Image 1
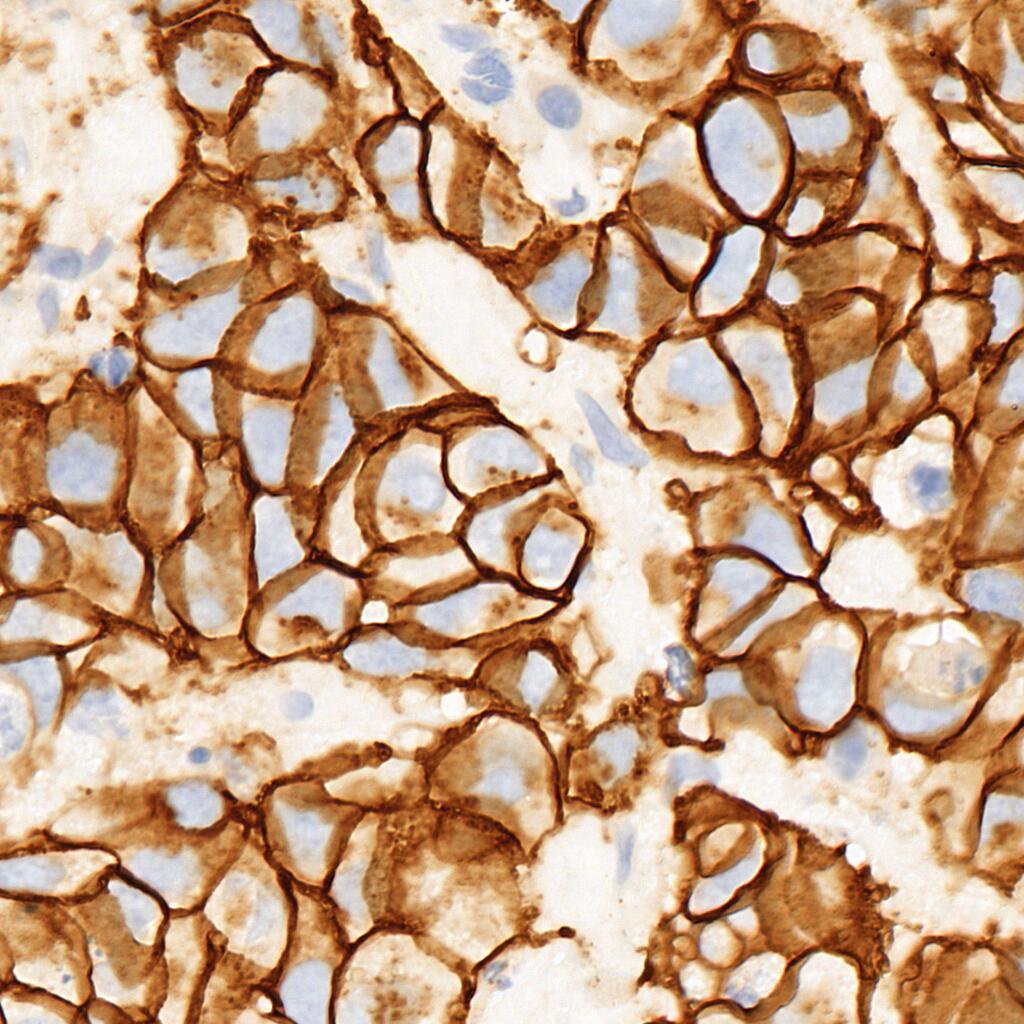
Breast carcinoma, HER2 immunostain.
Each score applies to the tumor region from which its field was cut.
{"region_her2_score": "3+", "interpretation": "positive"}
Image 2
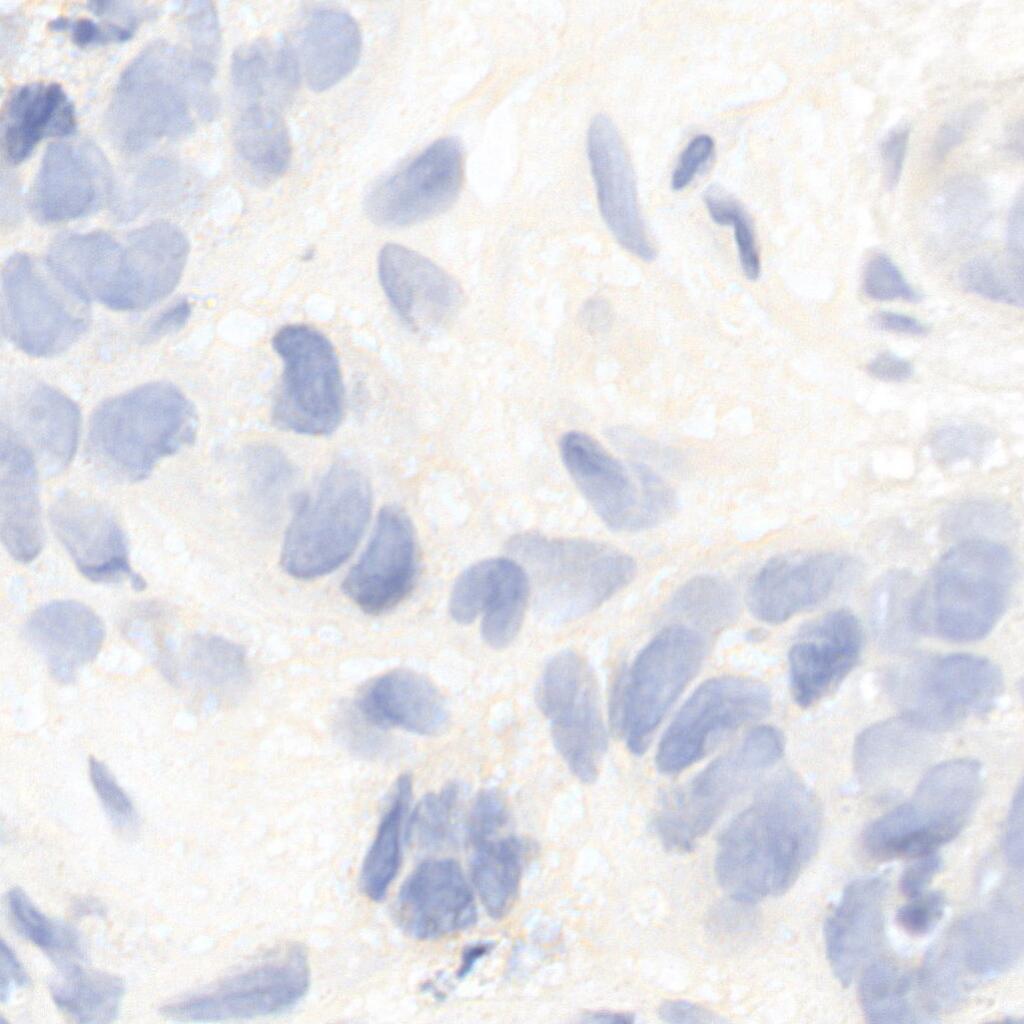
{"region_her2_ihc_score": "0", "interpretation": "negative"}
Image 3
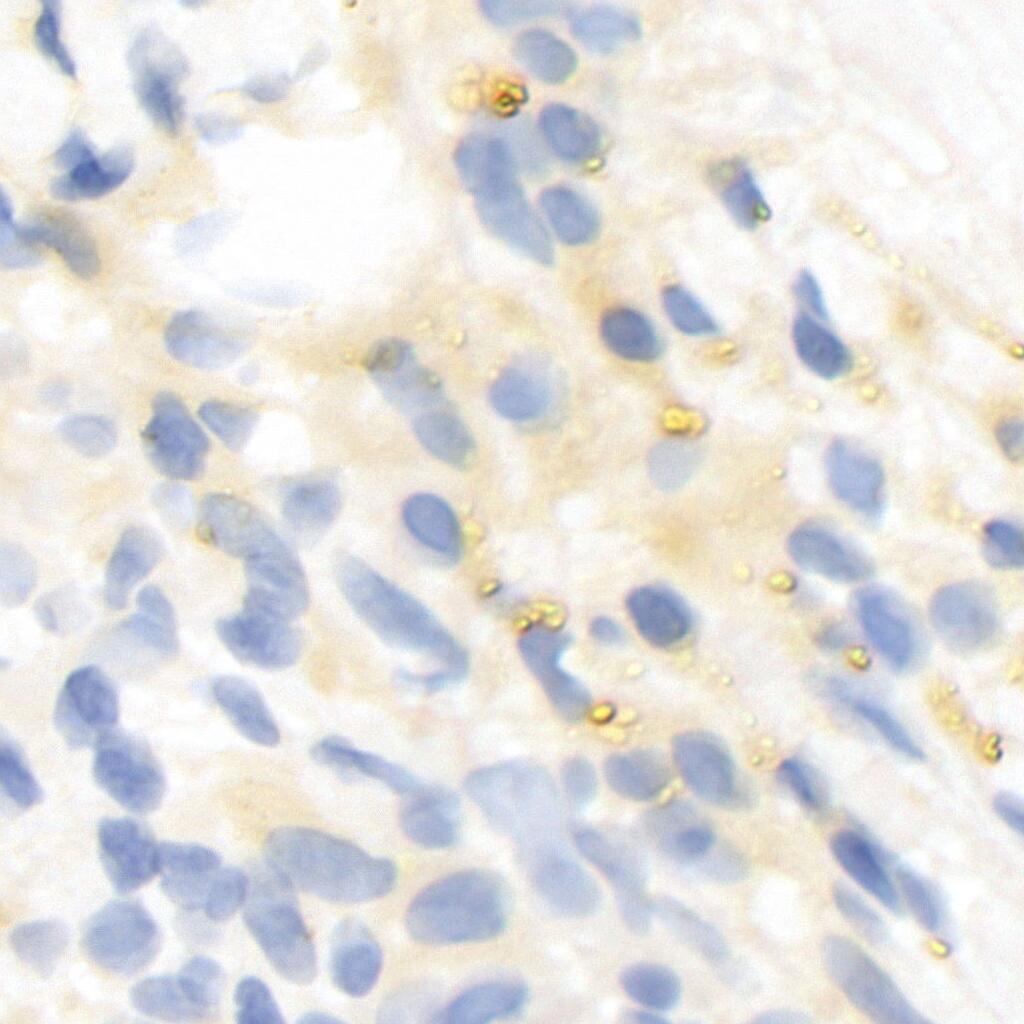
{"region_her2_ihc_score": "0", "interpretation": "negative"}
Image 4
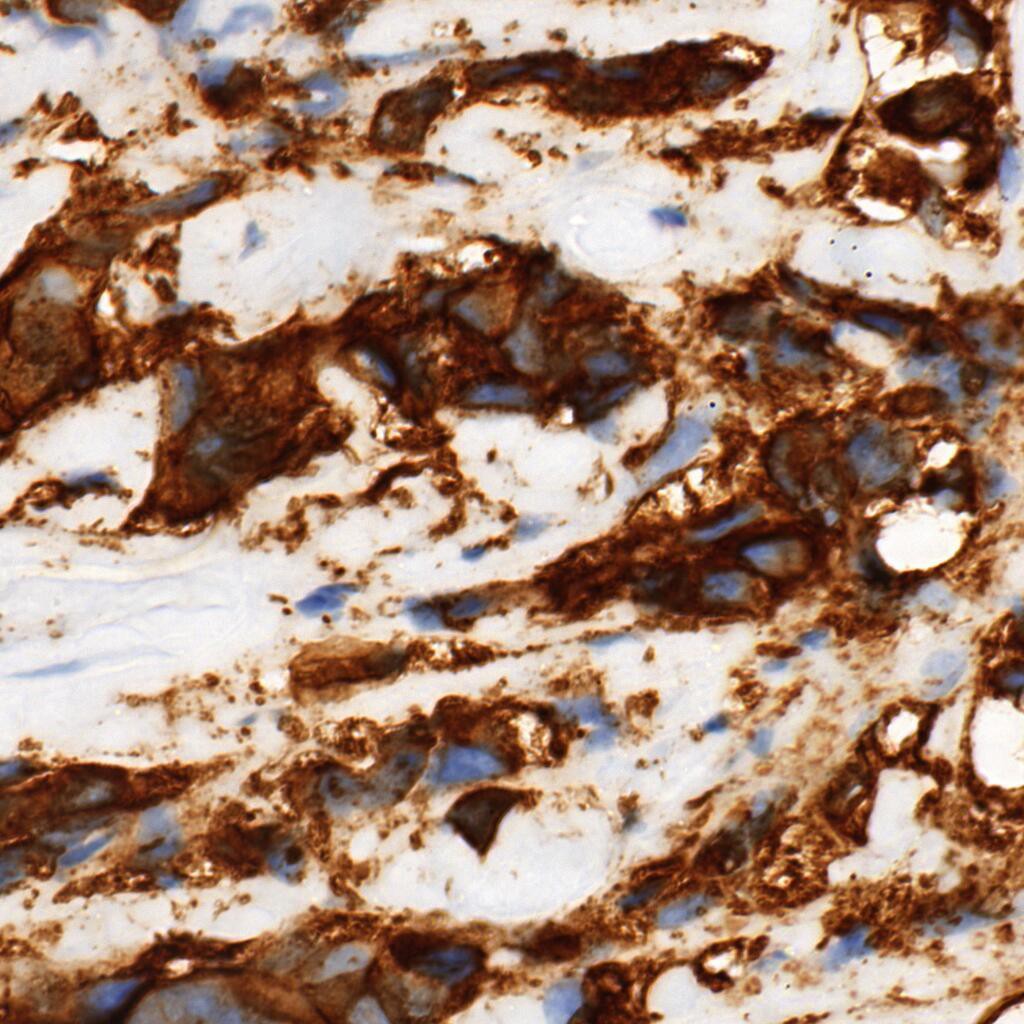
{"region_her2_score": "3+", "interpretation": "positive"}